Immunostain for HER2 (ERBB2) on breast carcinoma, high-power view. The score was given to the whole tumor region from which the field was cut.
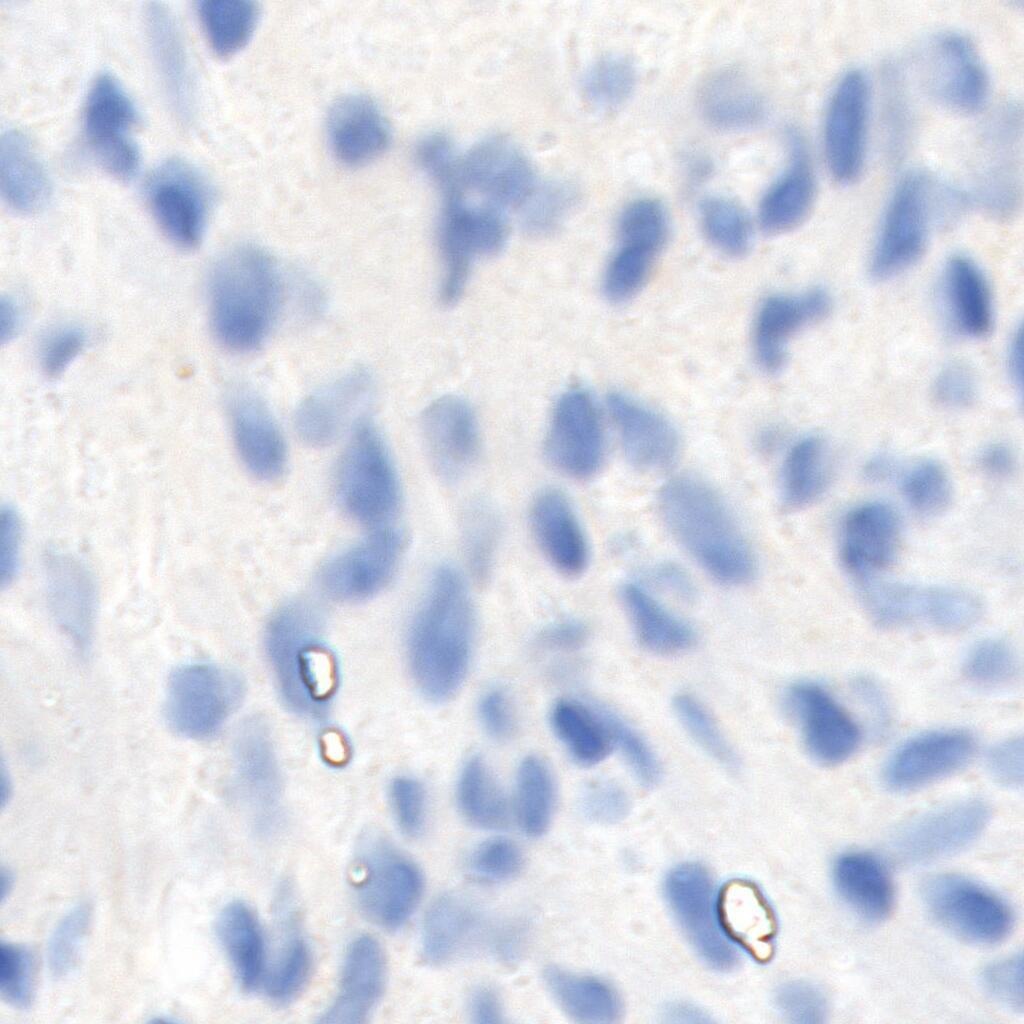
{"region_her2_ihc_score": "0", "interpretation": "negative"}